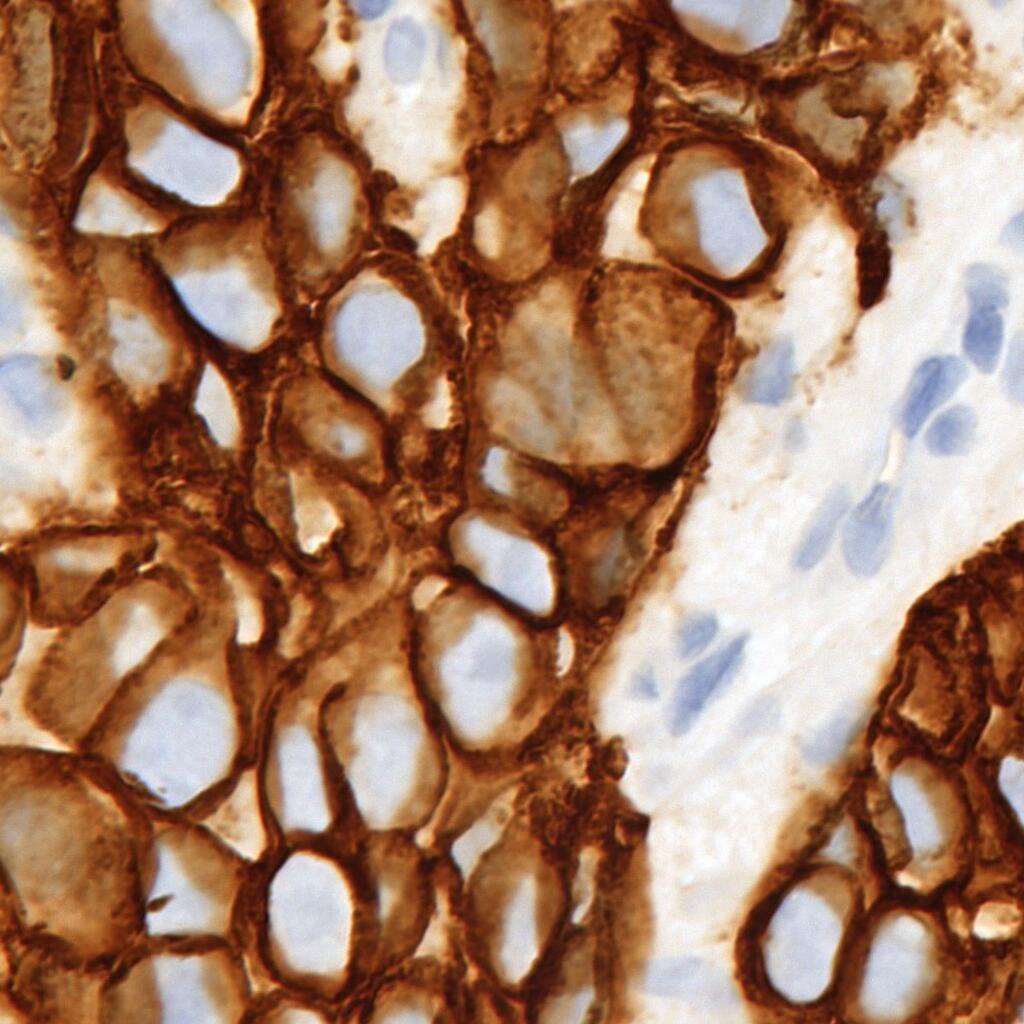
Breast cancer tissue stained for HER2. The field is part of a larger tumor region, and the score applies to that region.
IHC score of the tumor region: 3+
Interpretation: positive